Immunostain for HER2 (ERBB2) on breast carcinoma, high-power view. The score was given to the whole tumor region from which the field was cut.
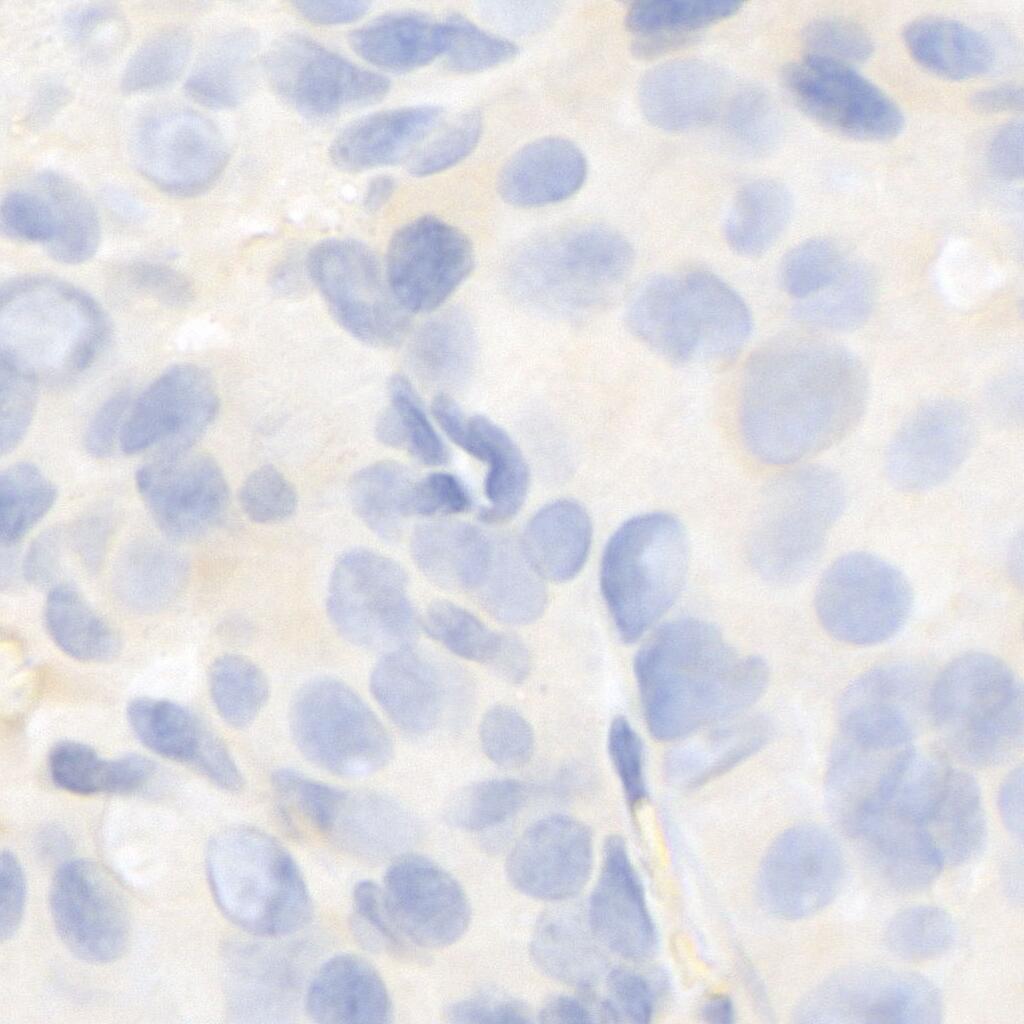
HER2 score of the region: 0 (negative).